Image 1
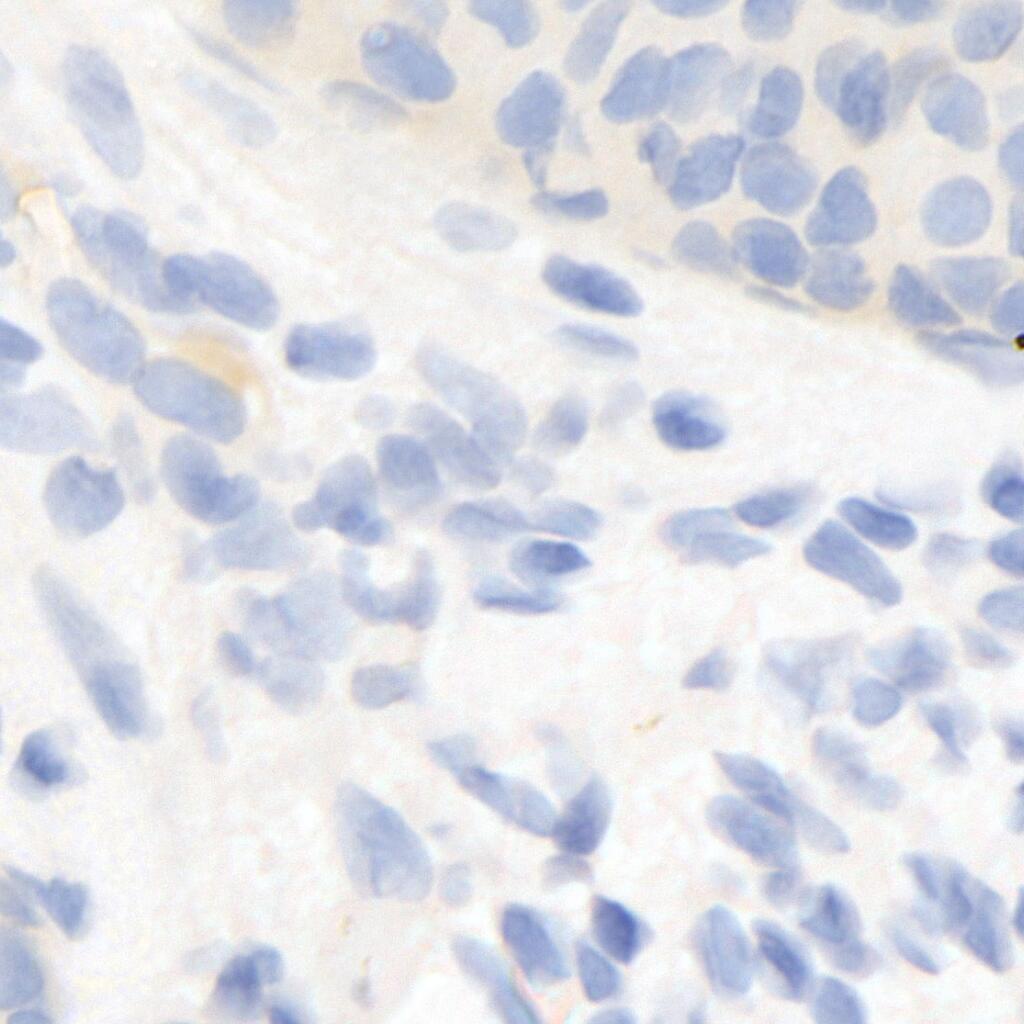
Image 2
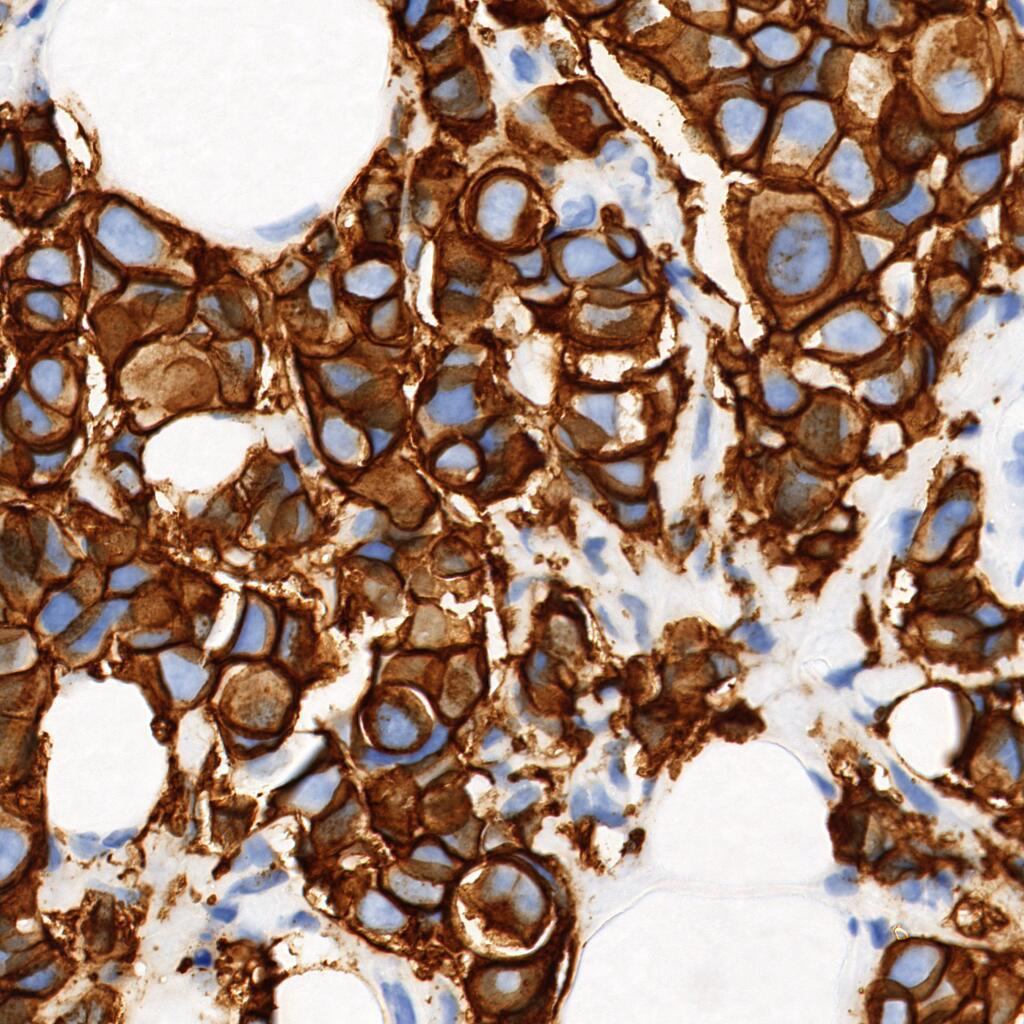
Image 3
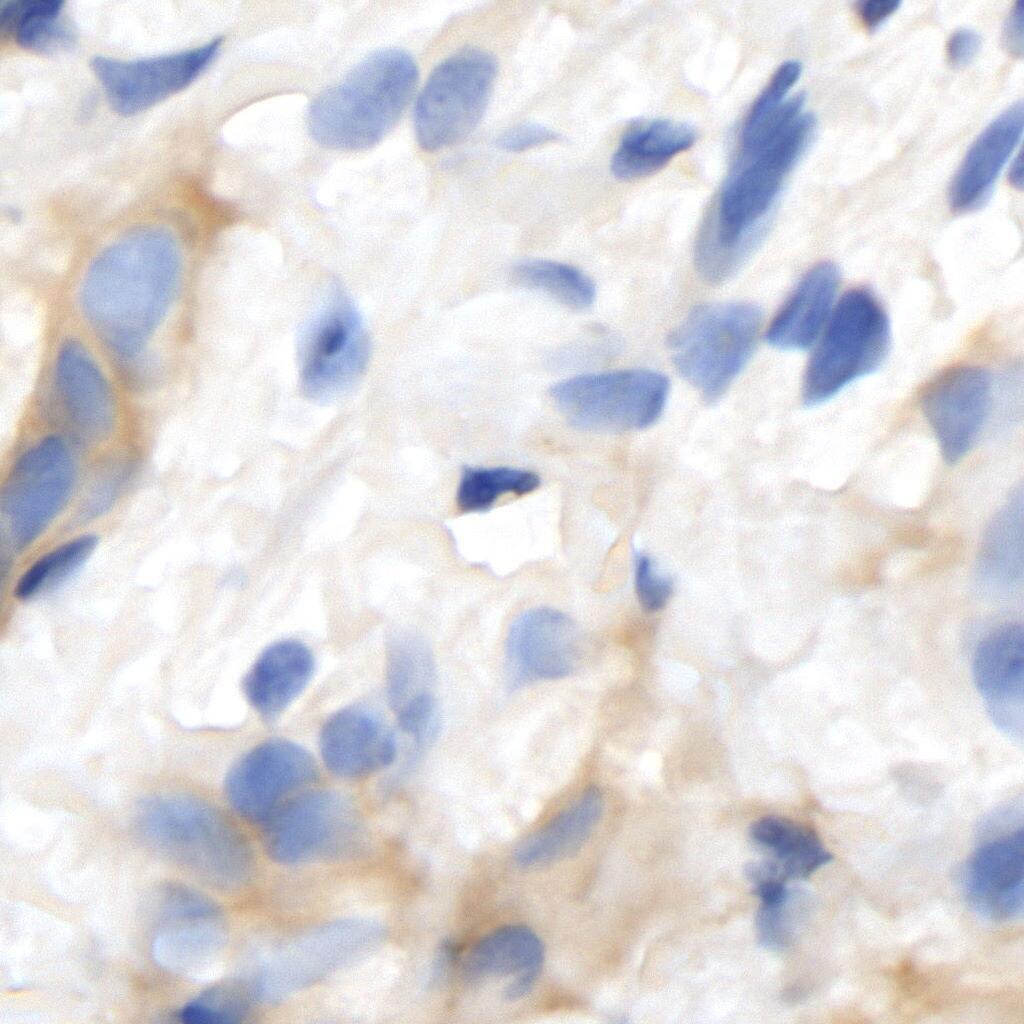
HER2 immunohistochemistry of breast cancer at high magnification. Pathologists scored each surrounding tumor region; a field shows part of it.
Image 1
{"region_her2_score": "0", "interpretation": "negative"}
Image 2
{"region_her2_ihc_score": "3+", "interpretation": "positive"}
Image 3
{"region_her2_score": "1+", "interpretation": "negative"}